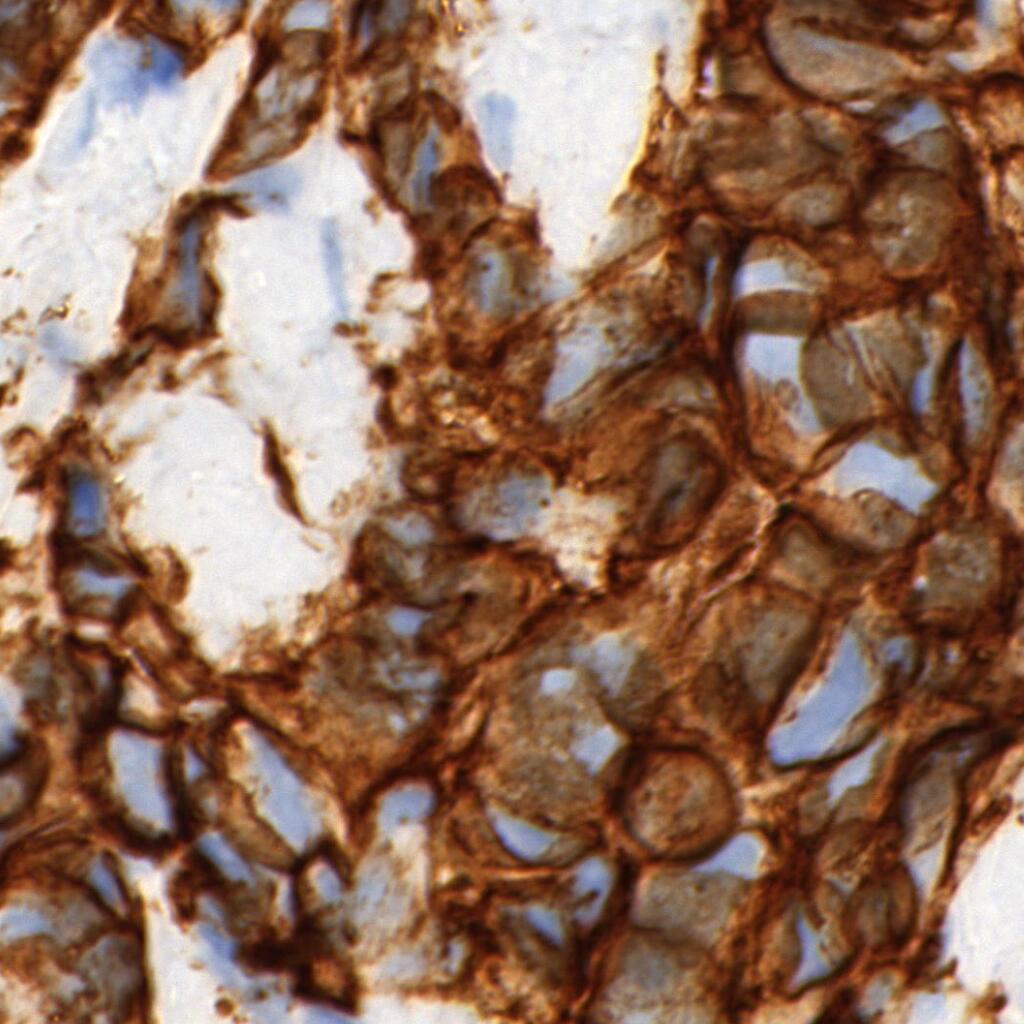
Breast carcinoma, HER2 immunostain.
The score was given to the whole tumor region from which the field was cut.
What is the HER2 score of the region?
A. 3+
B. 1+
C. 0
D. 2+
A. 3+